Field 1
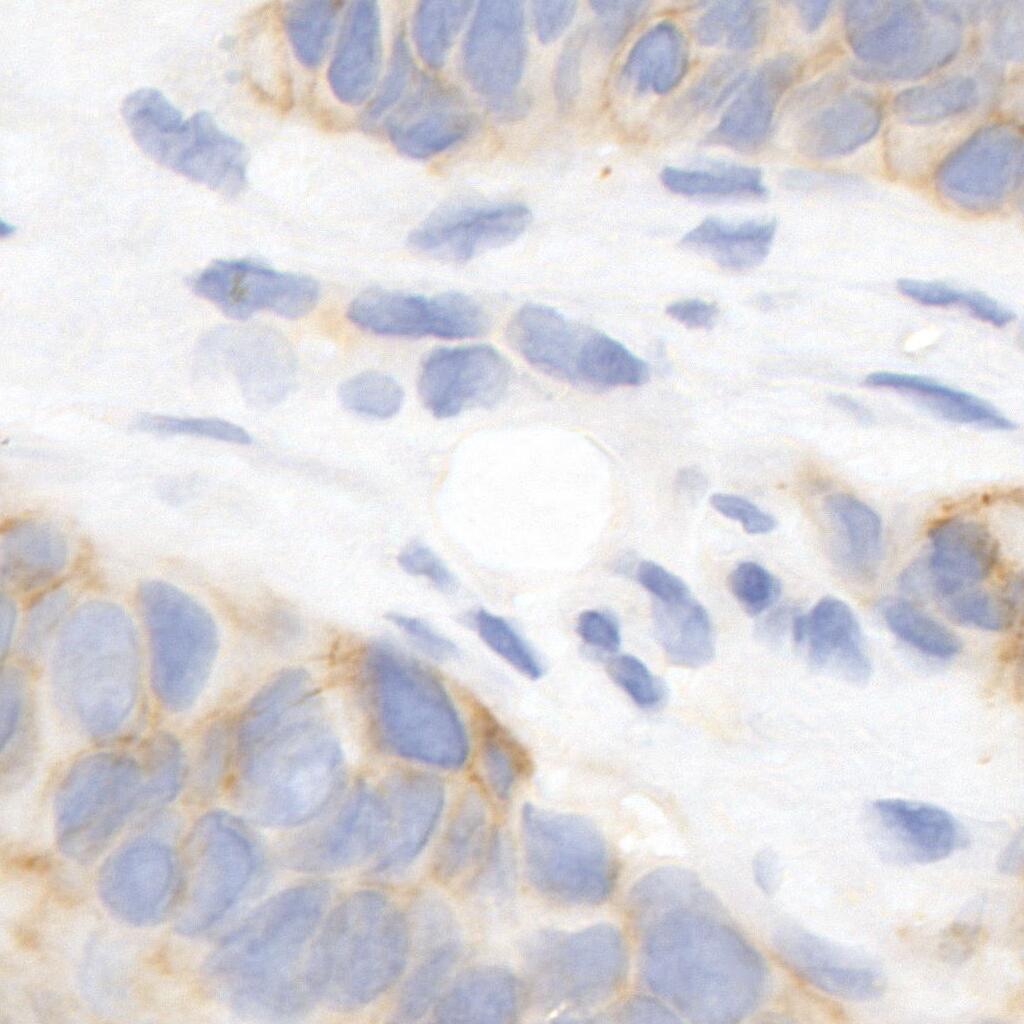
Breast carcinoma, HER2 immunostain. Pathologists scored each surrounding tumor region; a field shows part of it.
The region scores 1+, a score defined as faint or weak, incomplete membrane staining. The result is negative.
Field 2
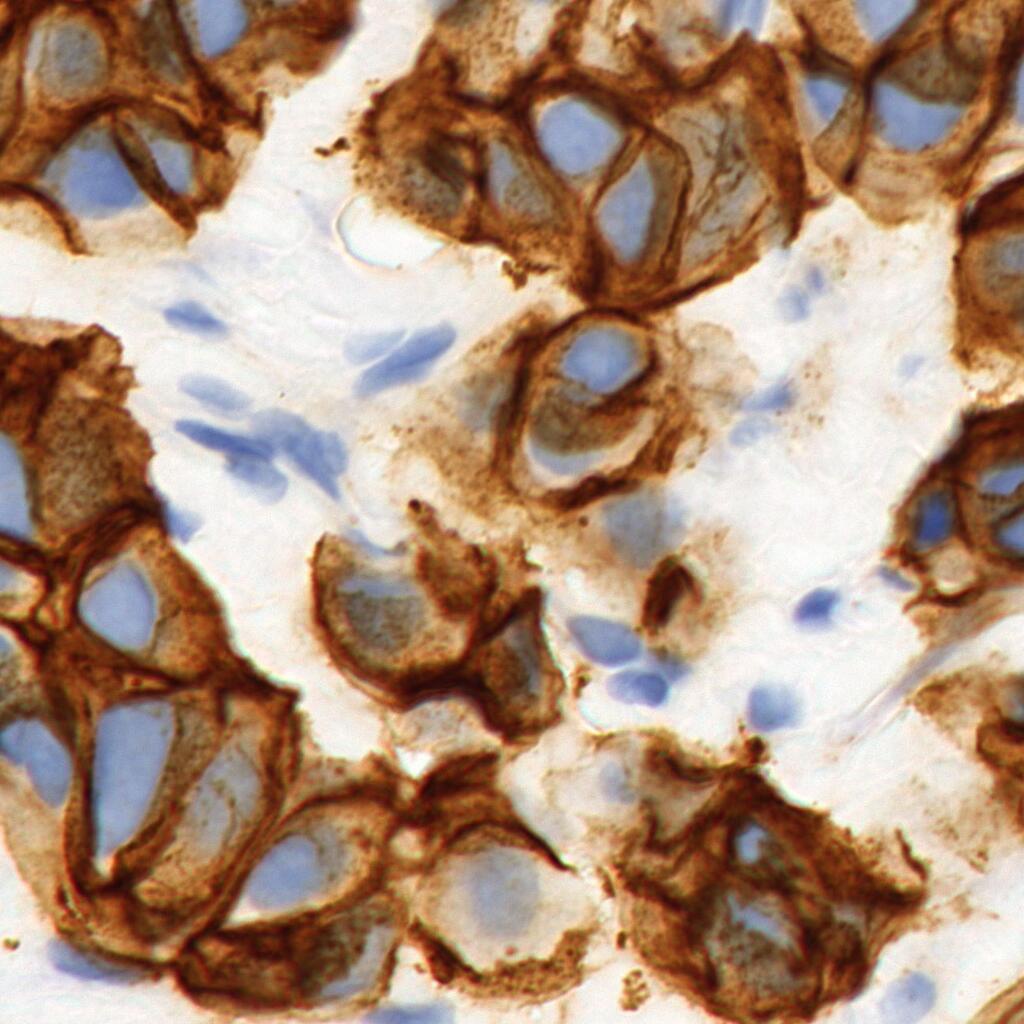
The region scores 3+, which is positive.
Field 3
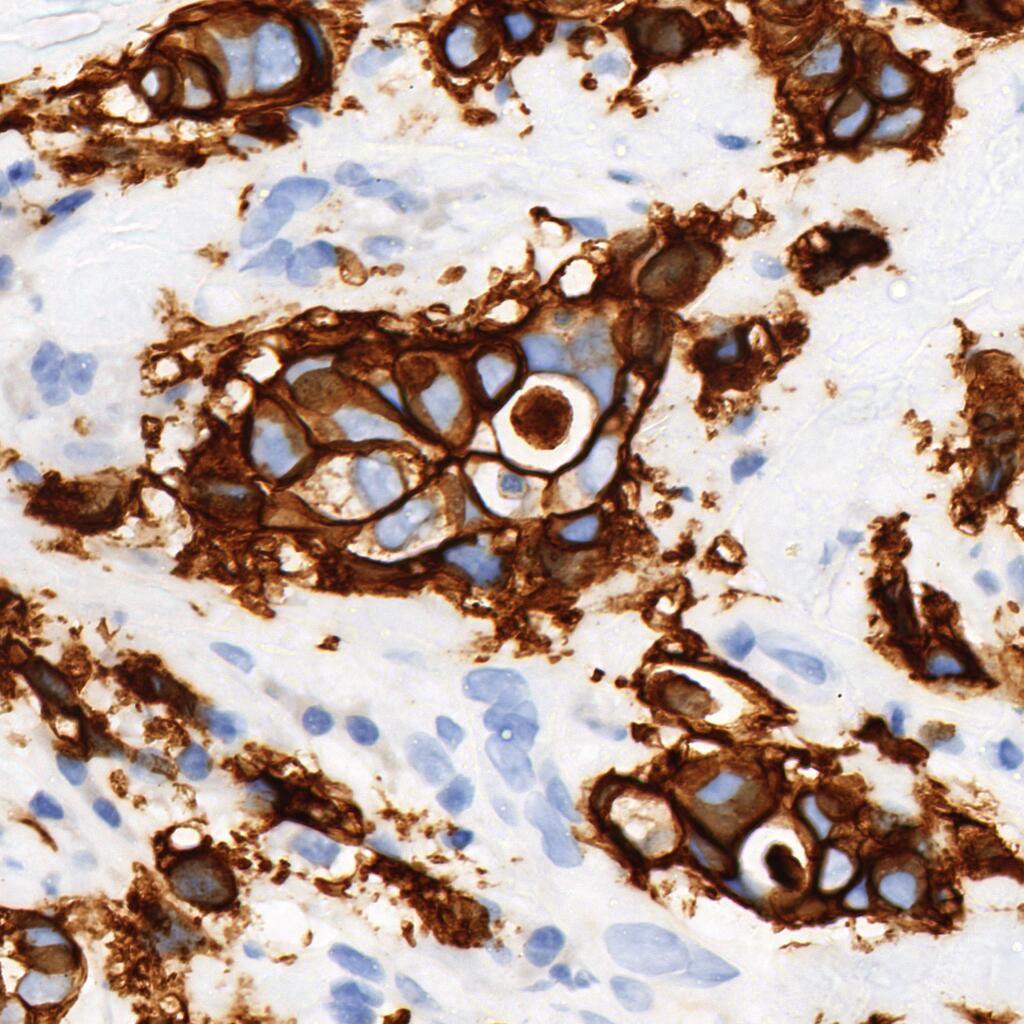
The region scores 3+, a score defined as strong, complete circumferential membrane staining in more than 10% of tumor cells. The result is positive.
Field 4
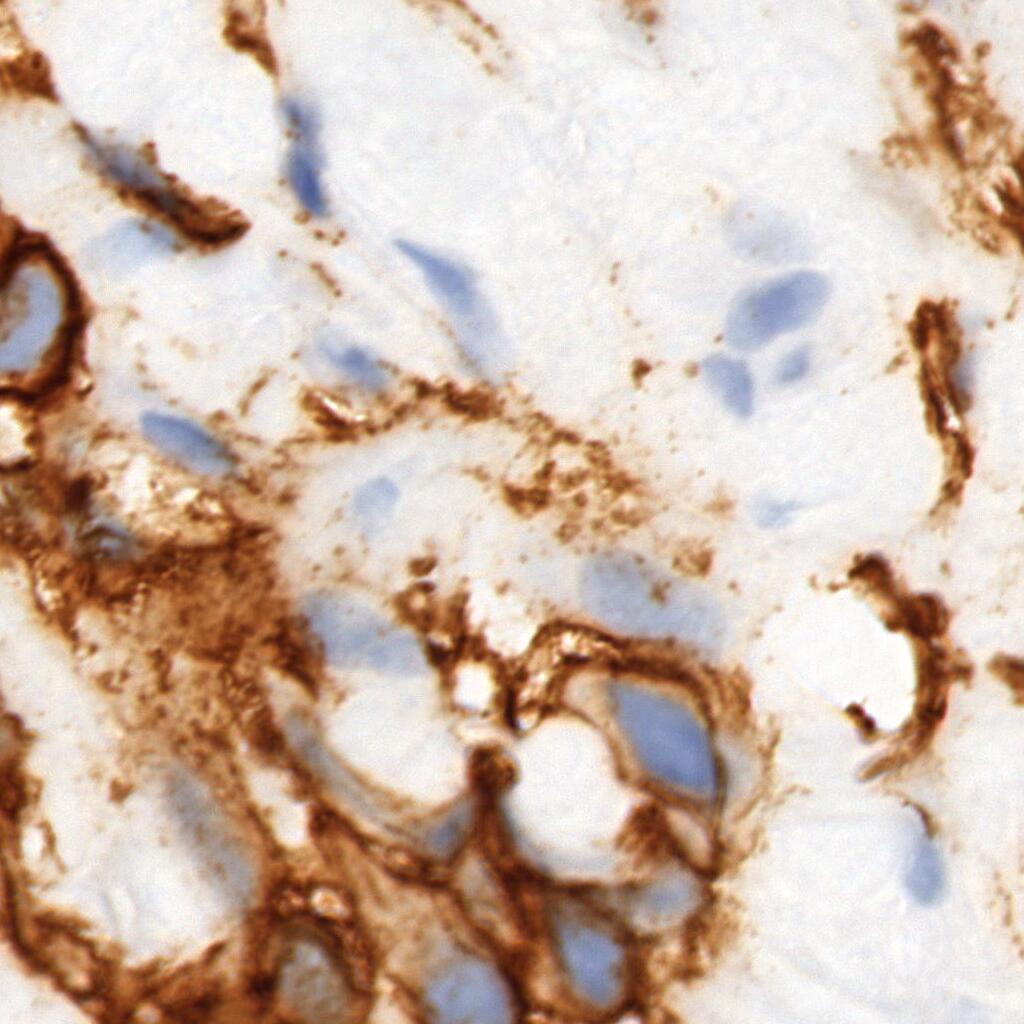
The region scores 3+, which is positive.